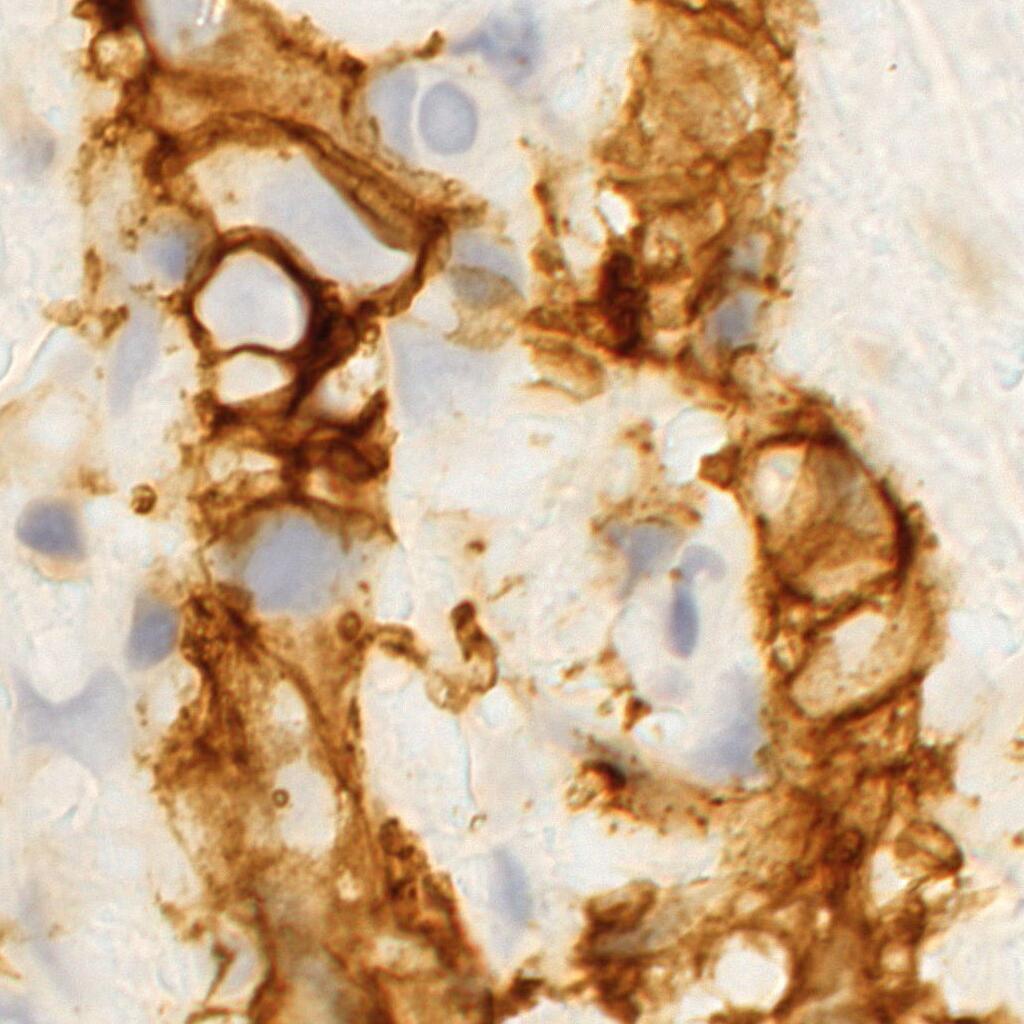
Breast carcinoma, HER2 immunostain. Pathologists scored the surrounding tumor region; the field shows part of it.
Region's HER2 IHC score: 3+
Interpretation: positive